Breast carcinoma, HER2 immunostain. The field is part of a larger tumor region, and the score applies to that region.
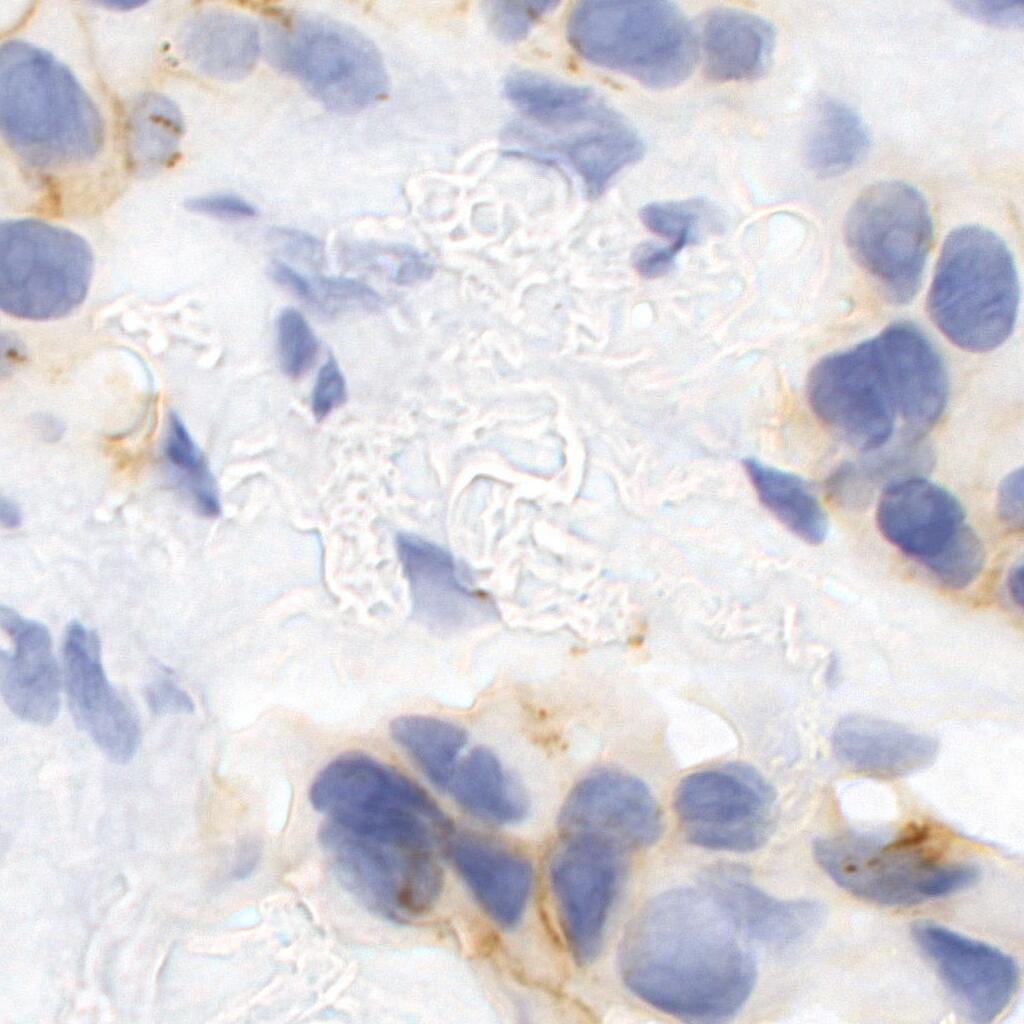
HER2 score of the region: 1+ (negative). One field does not decide a patient's score, which is read over all tumor cells in the specimen.